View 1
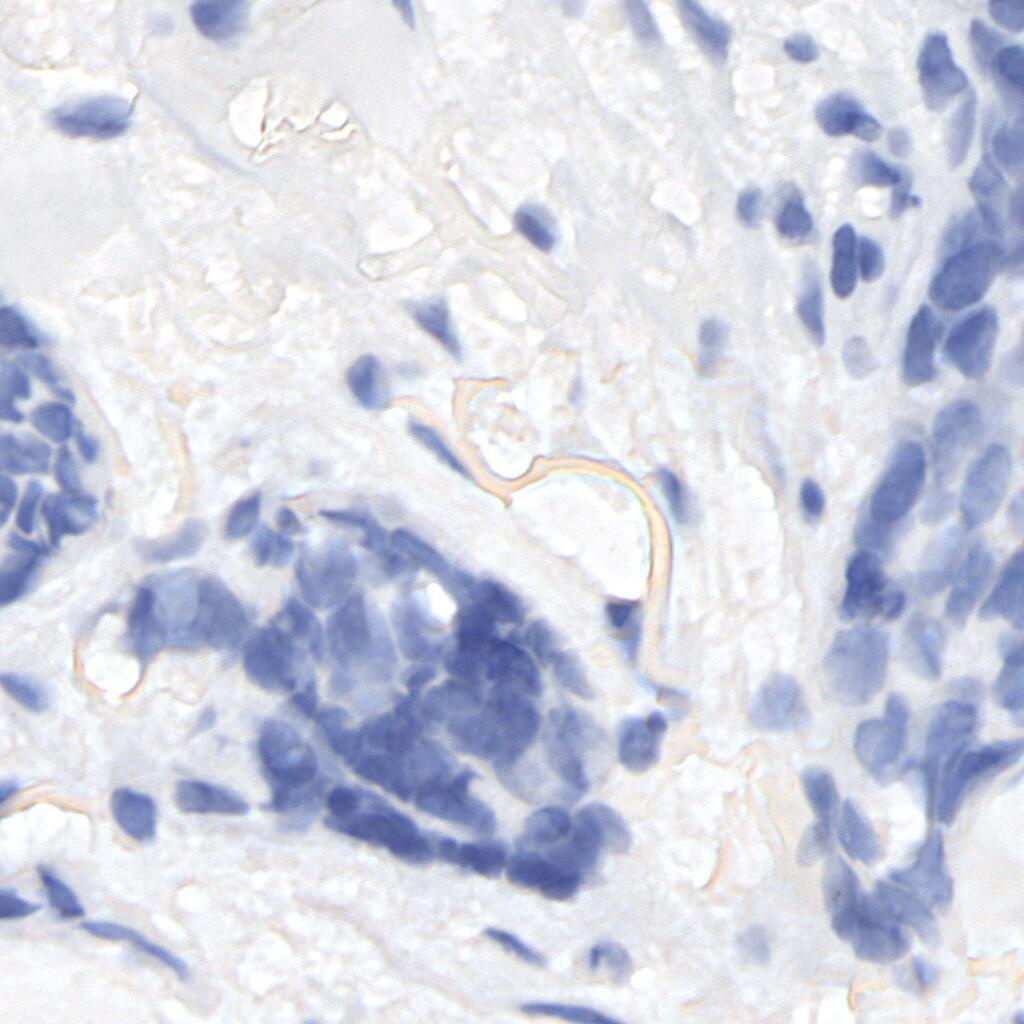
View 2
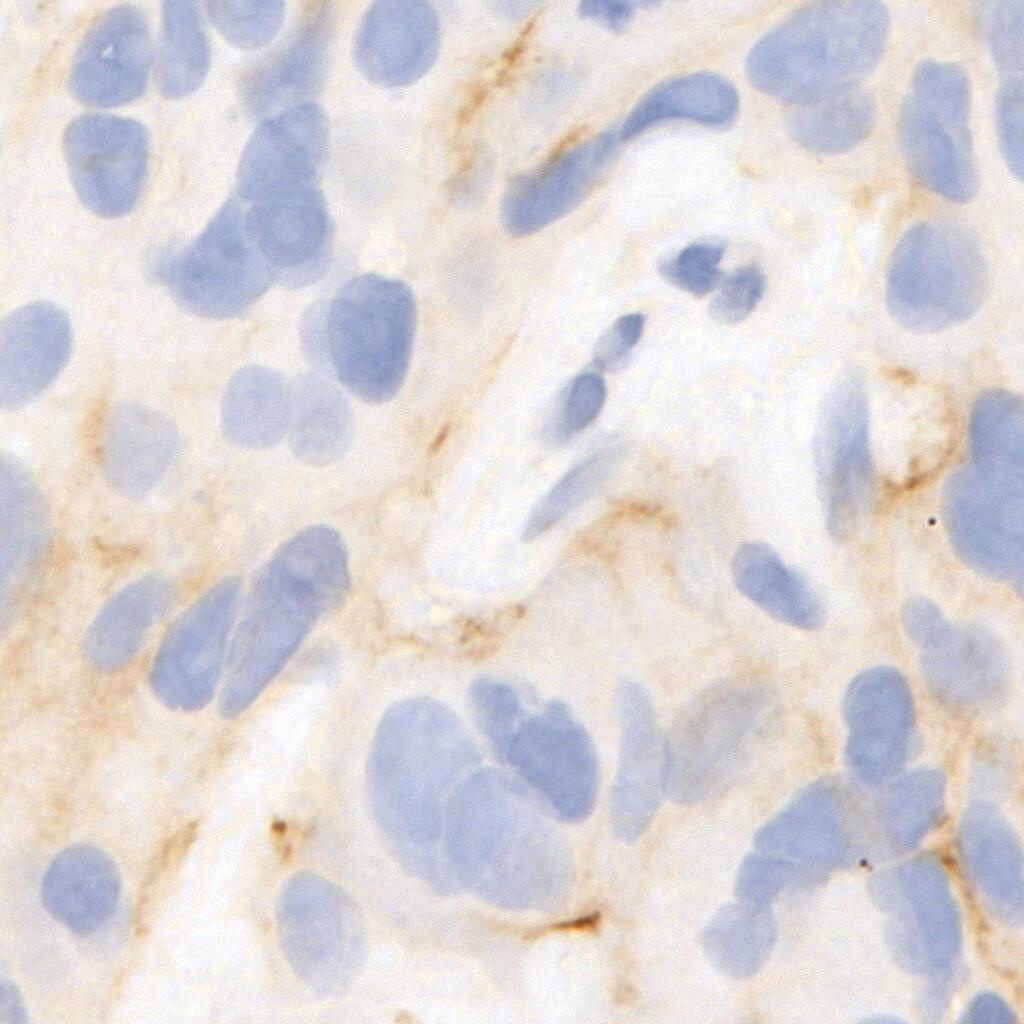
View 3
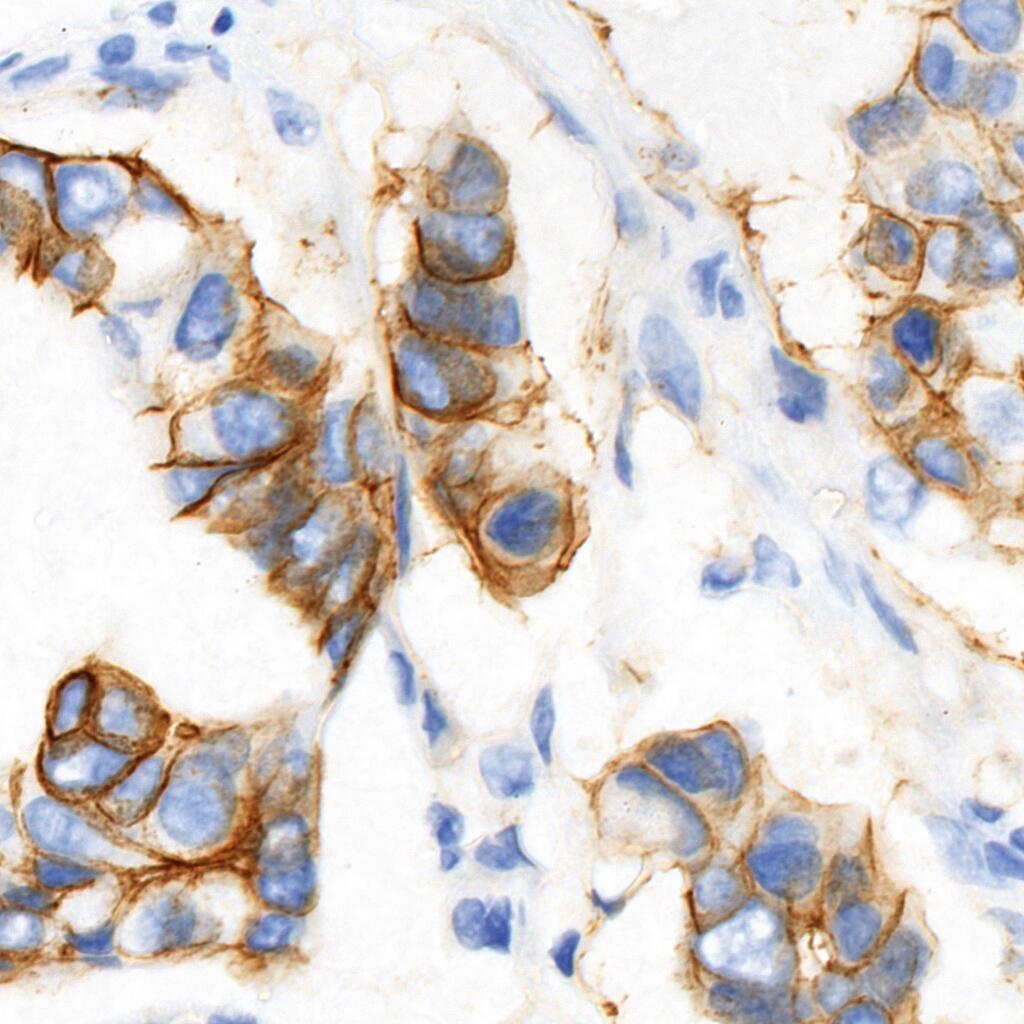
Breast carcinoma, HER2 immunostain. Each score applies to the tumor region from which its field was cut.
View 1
Region's HER2 IHC score: 0, negative.
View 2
IHC score of the tumor region: 1+, negative. This score means faint or weak, incomplete membrane staining.
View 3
The region is equivocal for HER2 by immunohistochemistry (score 2+).